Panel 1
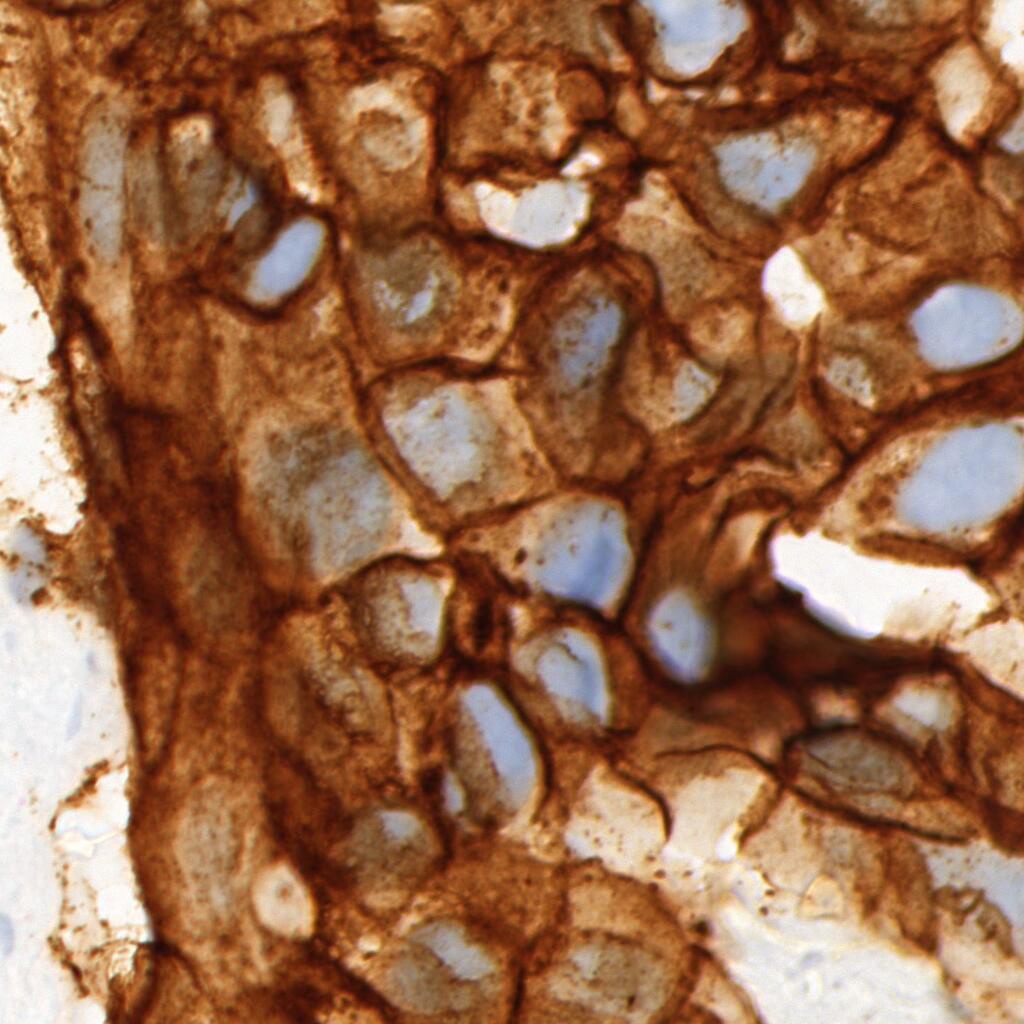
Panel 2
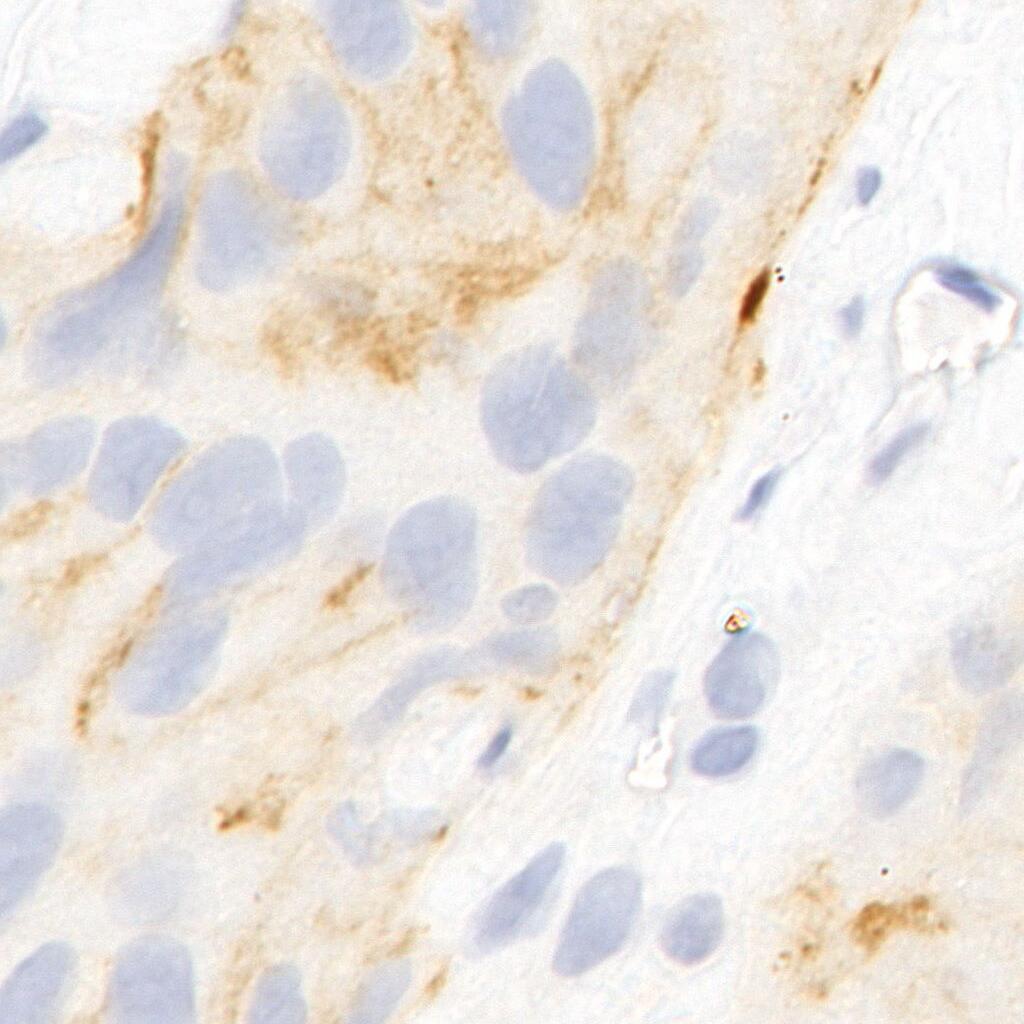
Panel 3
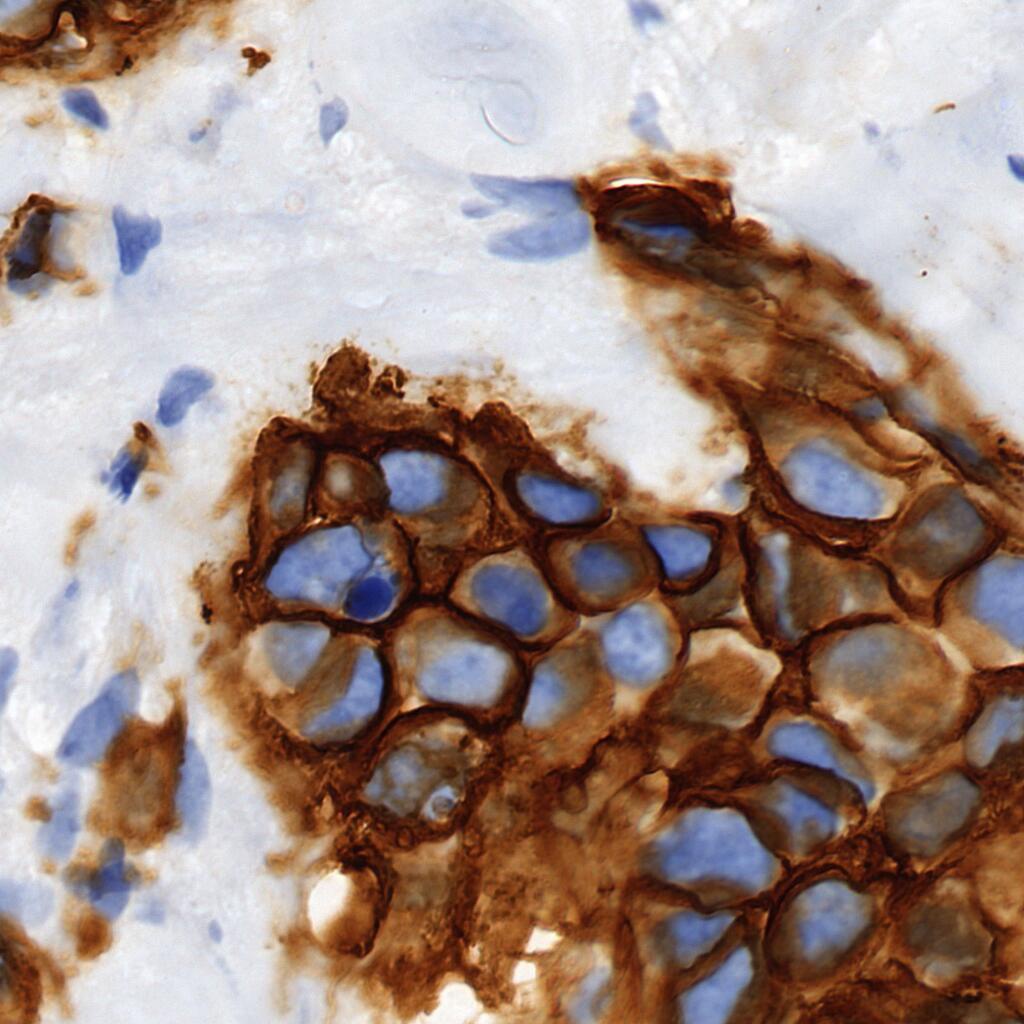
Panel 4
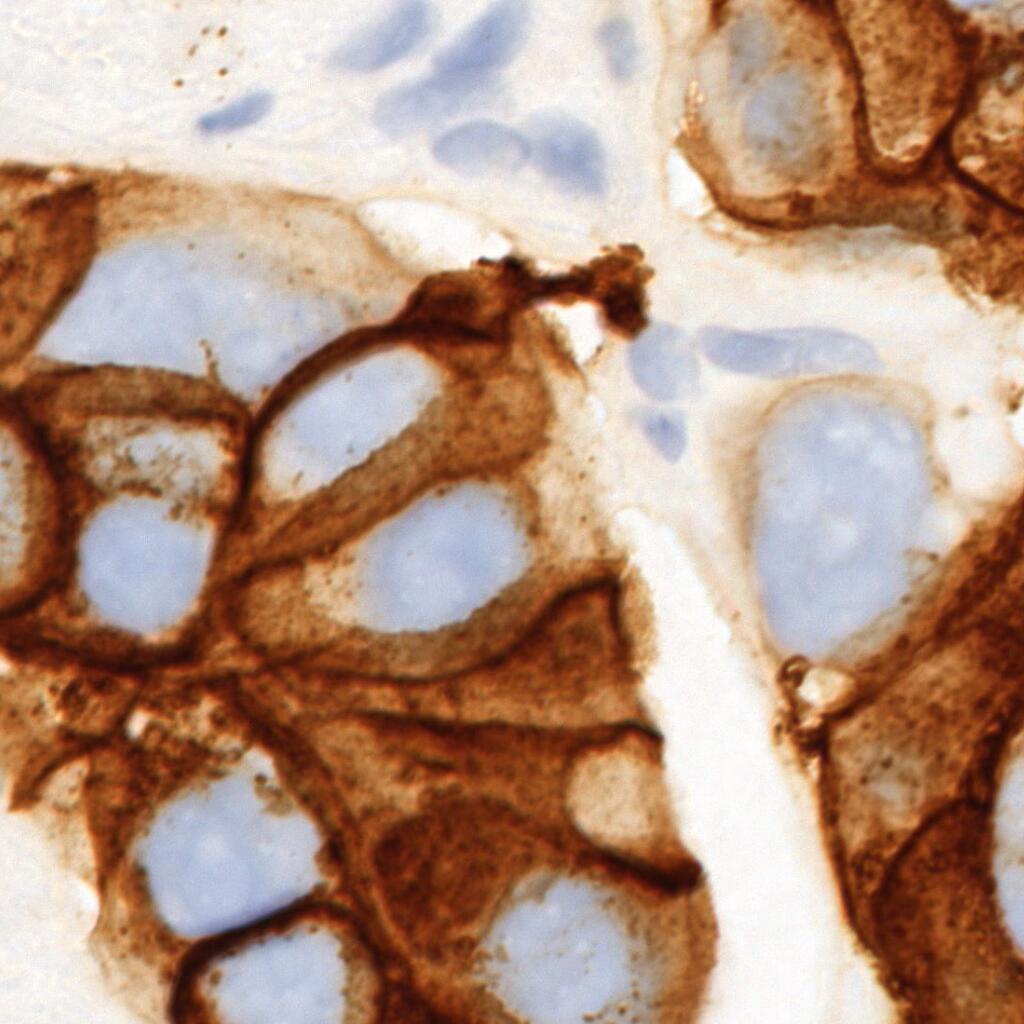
Immunostain for HER2 (ERBB2) on breast carcinoma, high-power view.
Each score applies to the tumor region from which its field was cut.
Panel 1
The region scores 3+, which is positive.
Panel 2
The region scores 1+, a score defined as faint or weak, incomplete membrane staining. The result is negative.
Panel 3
Region's HER2 IHC score: 3+ (positive).
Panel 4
The region scores 3+, a score defined as strong, complete circumferential membrane staining in more than 10% of tumor cells. The result is positive.